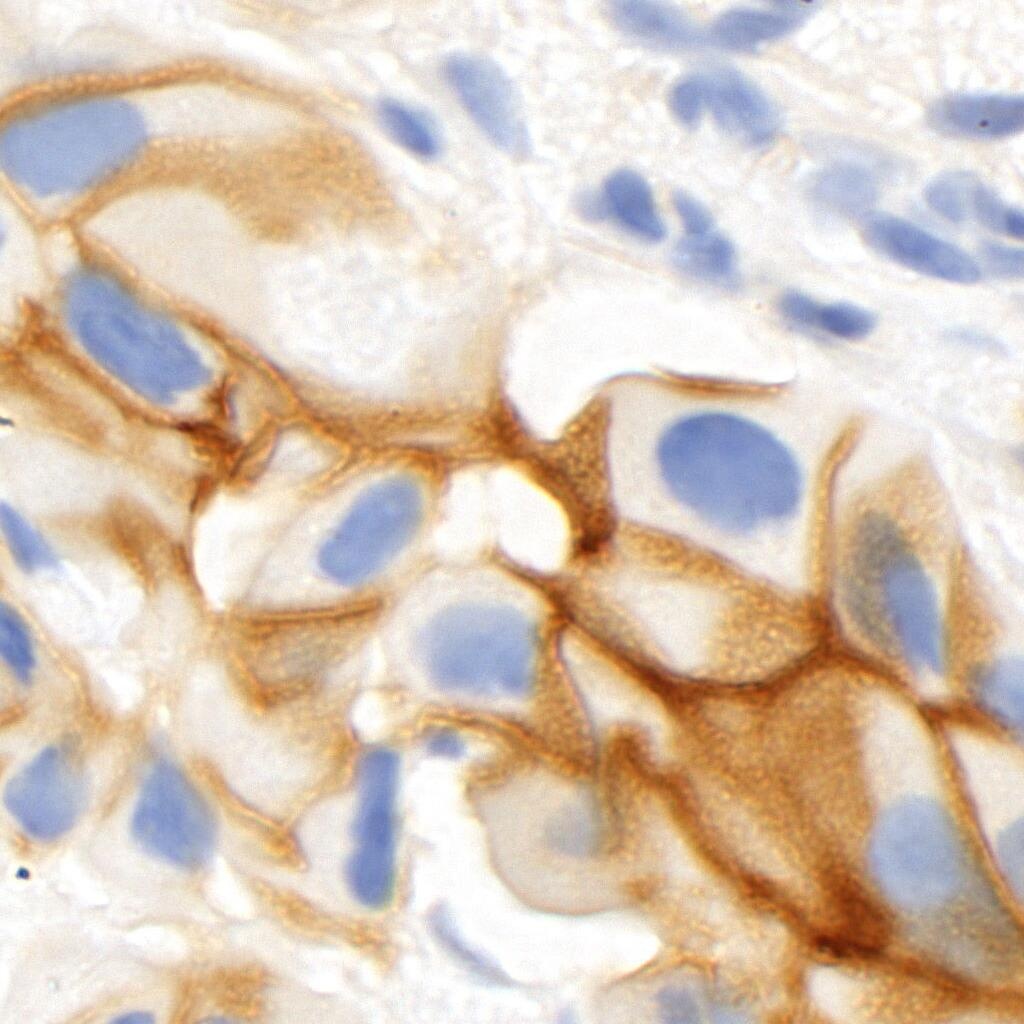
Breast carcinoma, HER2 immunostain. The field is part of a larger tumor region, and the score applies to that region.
HER2 score of the region: 2+
Interpretation: equivocal. In situ hybridization is needed.